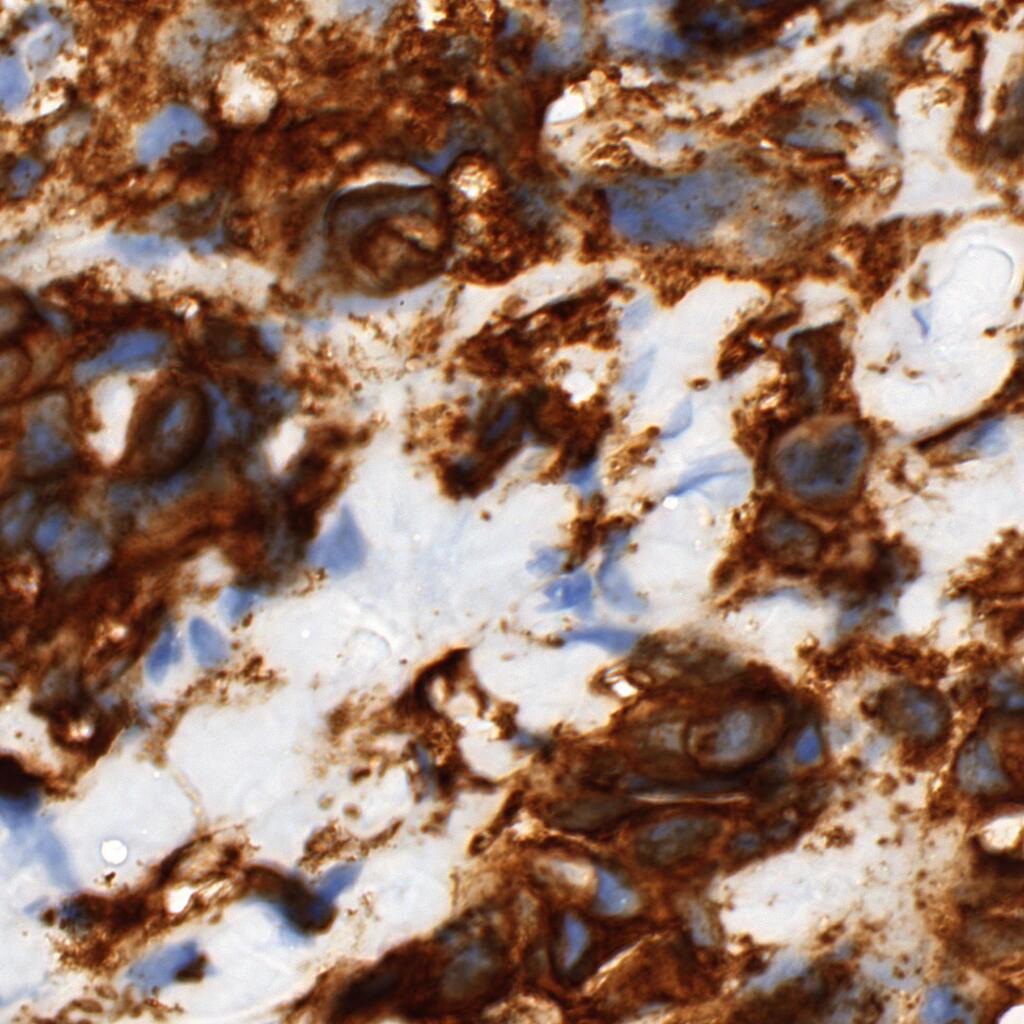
Breast cancer tissue stained for HER2.
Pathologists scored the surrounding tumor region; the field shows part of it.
HER2 score of the region: 3+
Interpretation: positive